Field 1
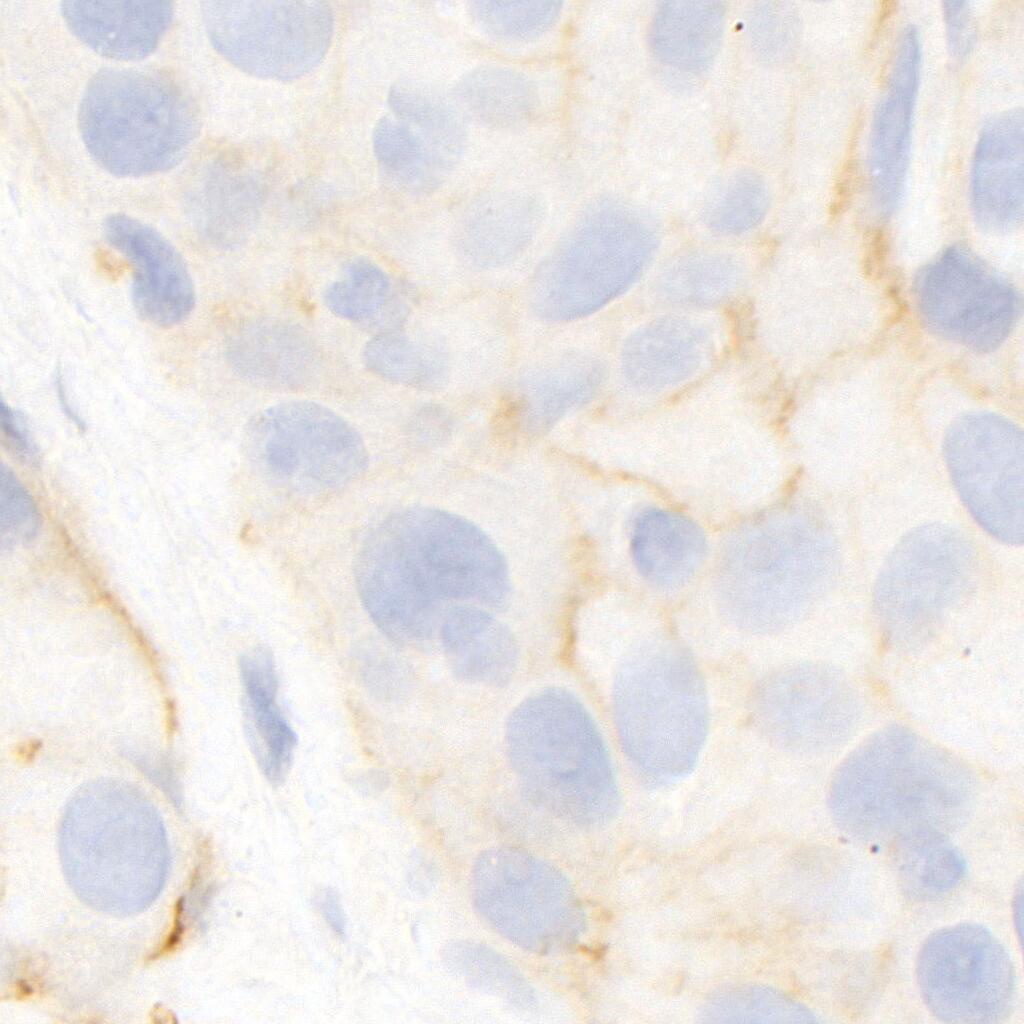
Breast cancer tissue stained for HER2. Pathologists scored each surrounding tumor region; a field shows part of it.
HER2 score of the region: 1+, negative. This score means faint or weak, incomplete membrane staining.
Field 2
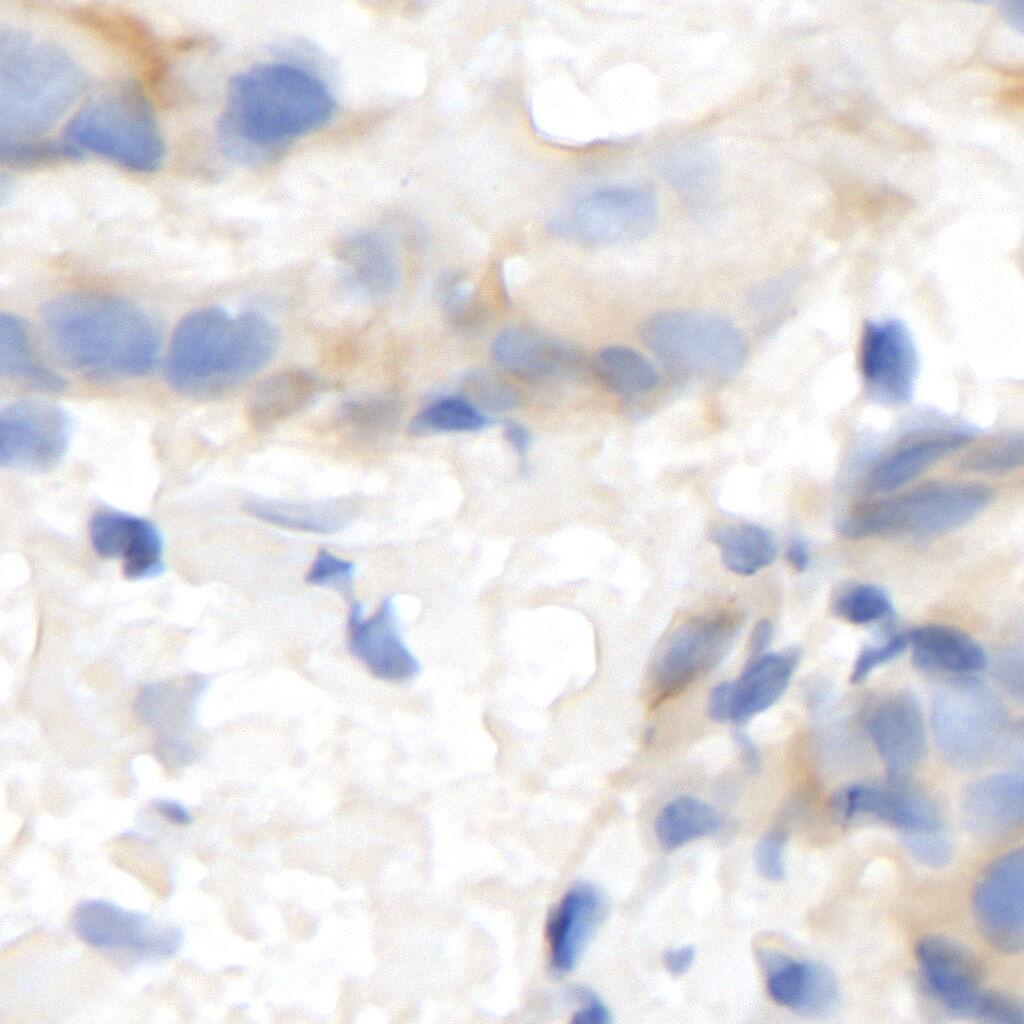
Region's HER2 IHC score: 1+, negative.